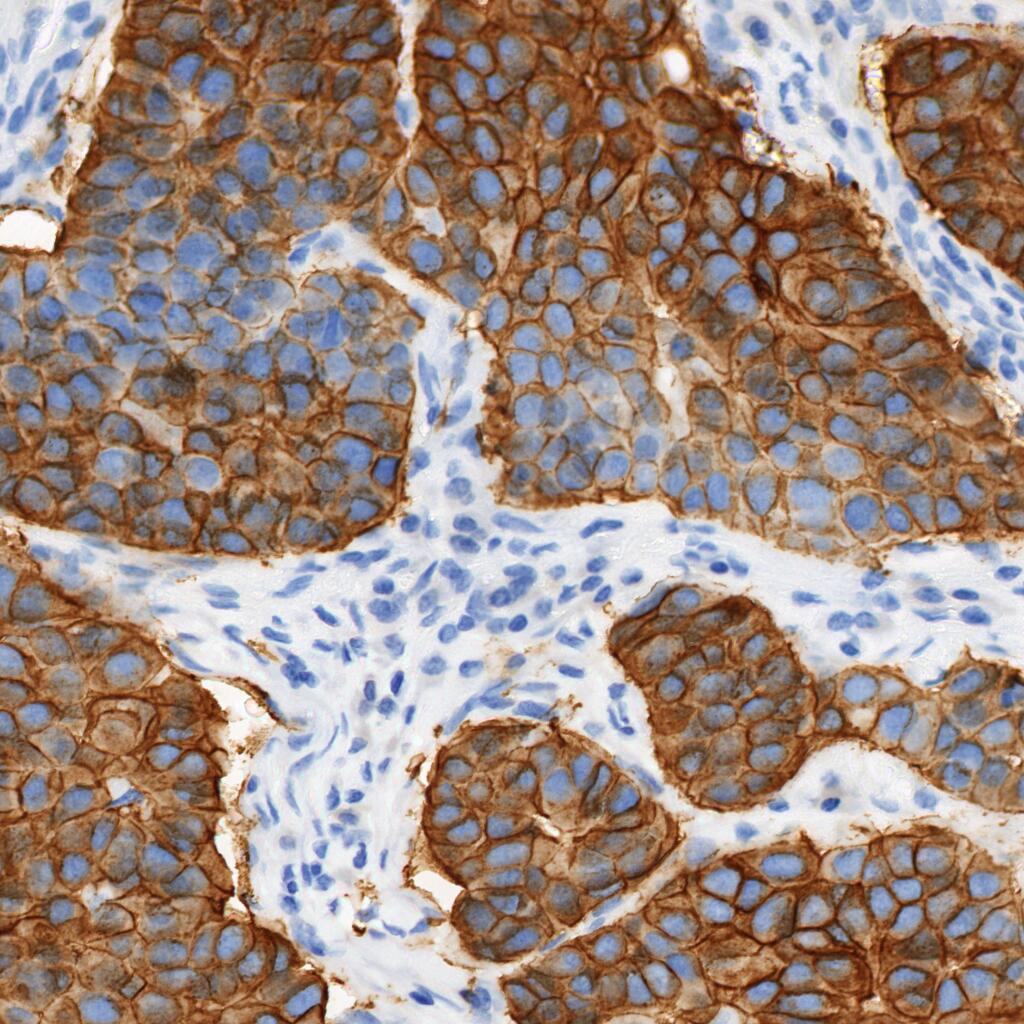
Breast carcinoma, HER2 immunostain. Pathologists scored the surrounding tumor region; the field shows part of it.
HER2 score of the region: 3+
Interpretation: positive